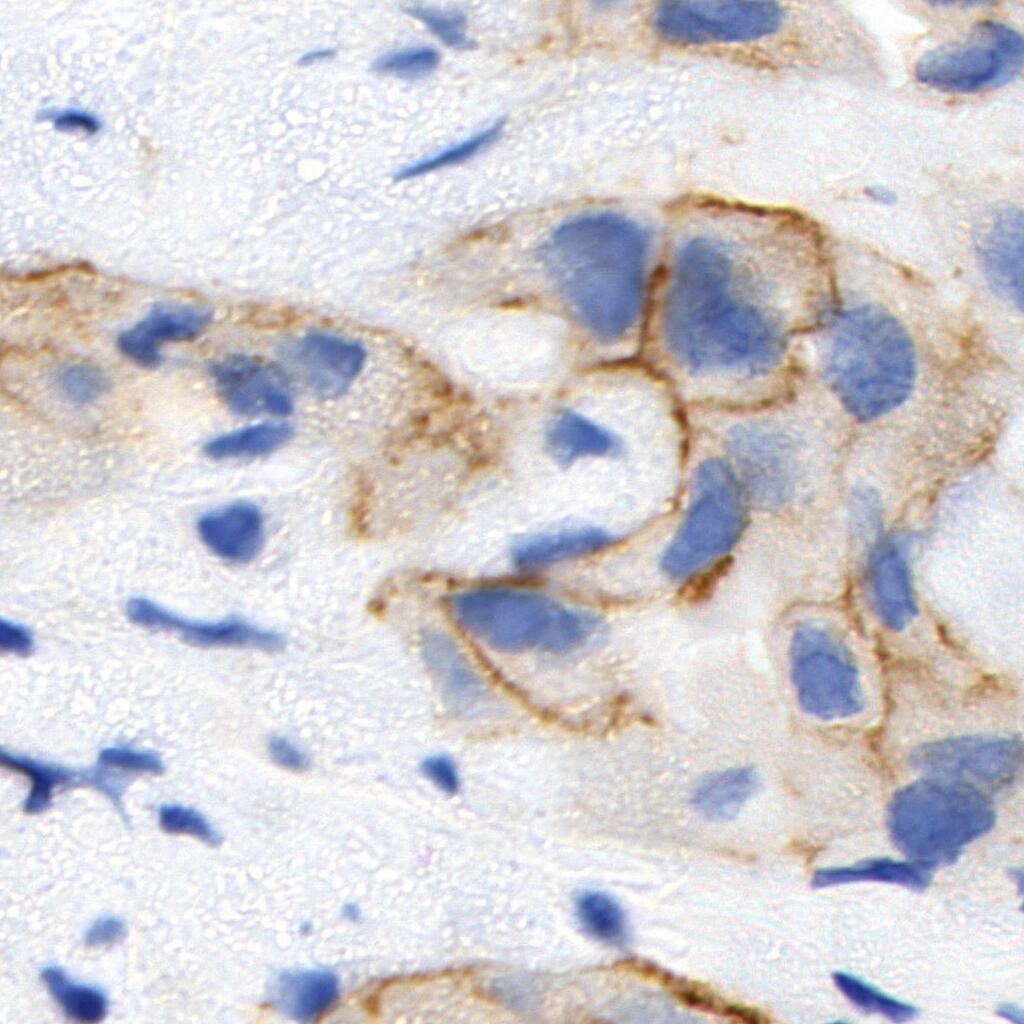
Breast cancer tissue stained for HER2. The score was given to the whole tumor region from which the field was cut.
The region is equivocal for HER2 by immunohistochemistry (score 2+).